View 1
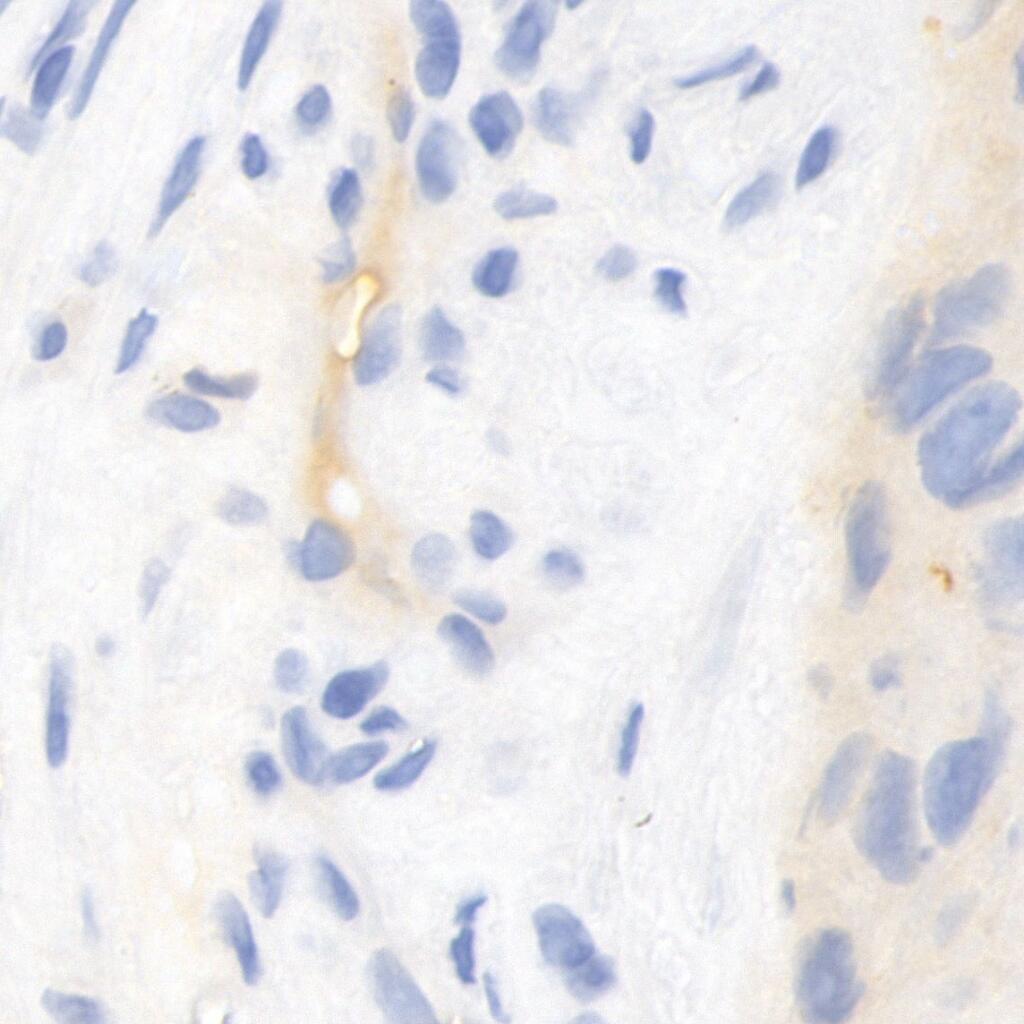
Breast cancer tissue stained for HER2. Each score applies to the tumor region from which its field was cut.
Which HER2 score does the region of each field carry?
HER2 score of the region: 0, negative. A patient's HER2 score is read over the whole tumor, not one field.
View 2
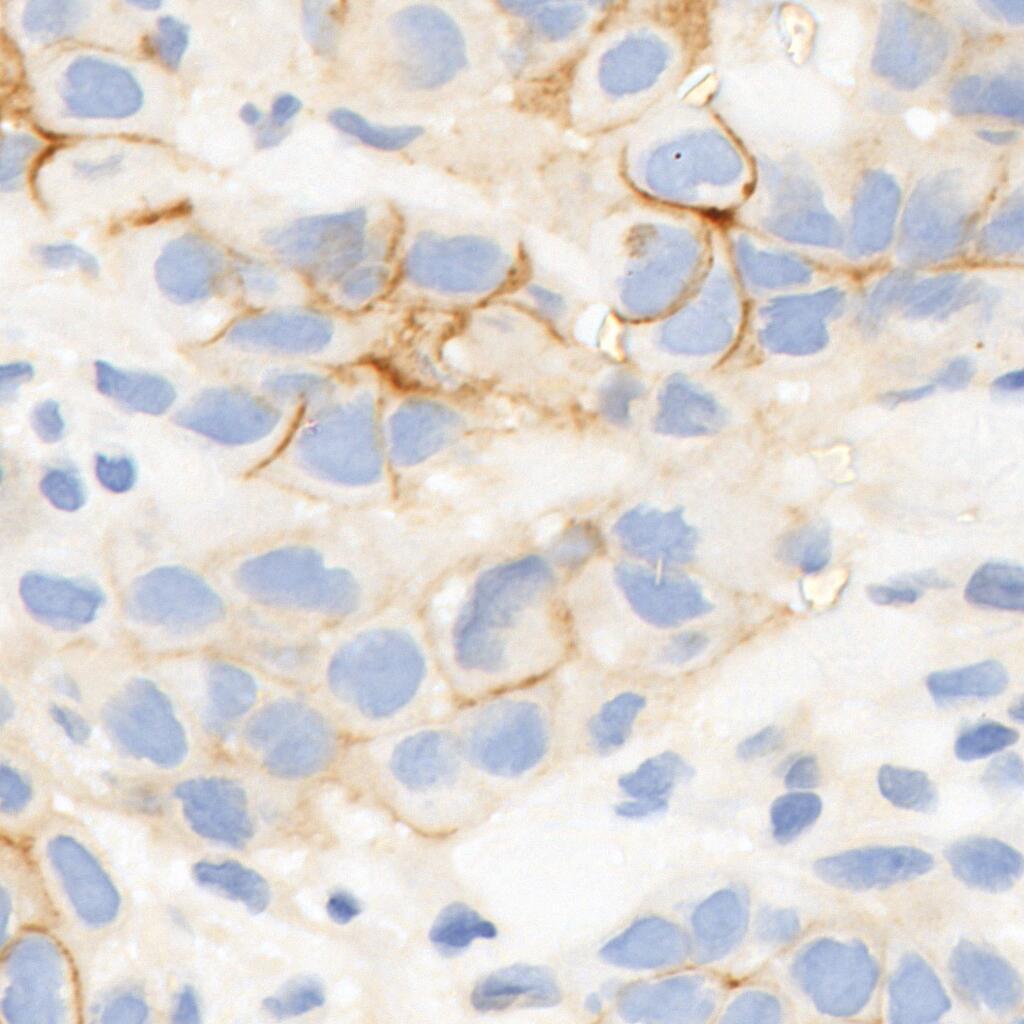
HER2 score of the region: 1+ (negative).
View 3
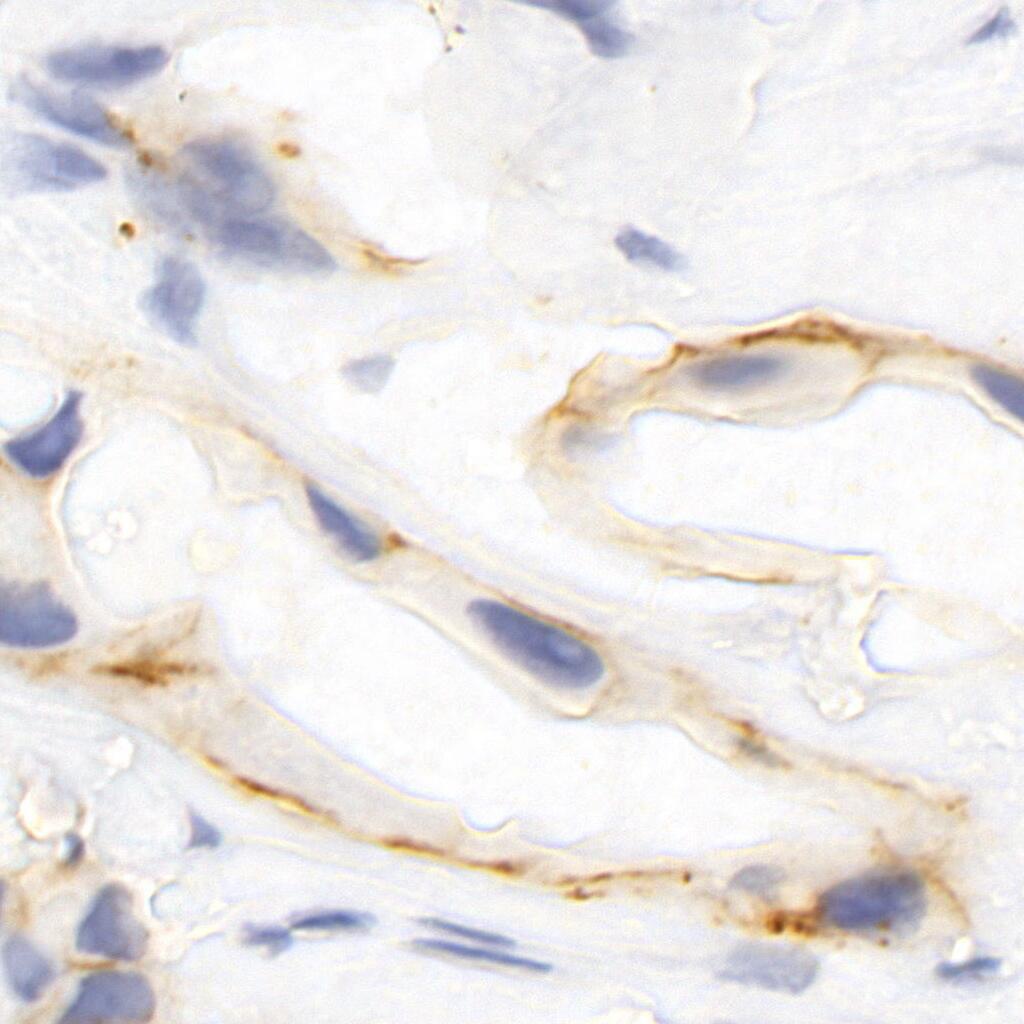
The region scores 1+, which is negative.